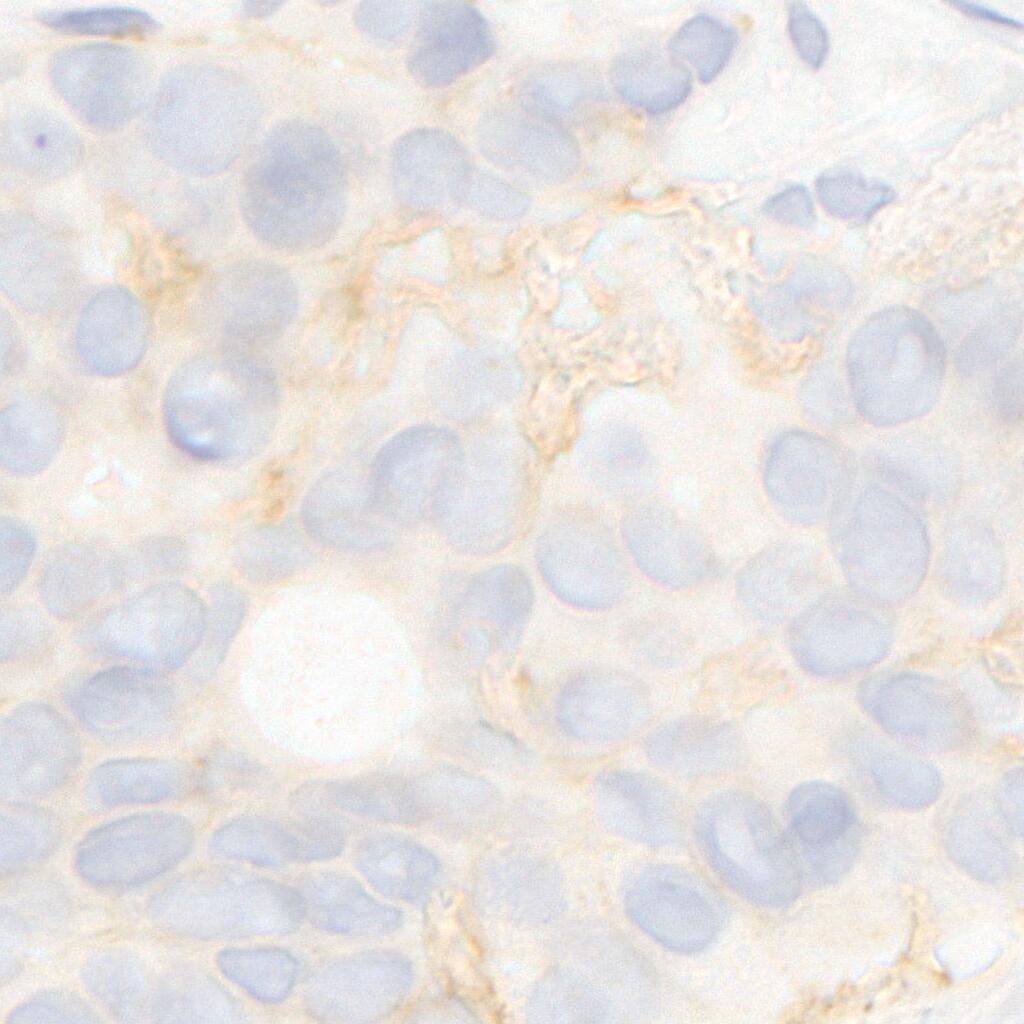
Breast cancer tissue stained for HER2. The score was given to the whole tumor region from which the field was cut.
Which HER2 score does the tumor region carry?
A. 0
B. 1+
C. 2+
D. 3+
A. 0